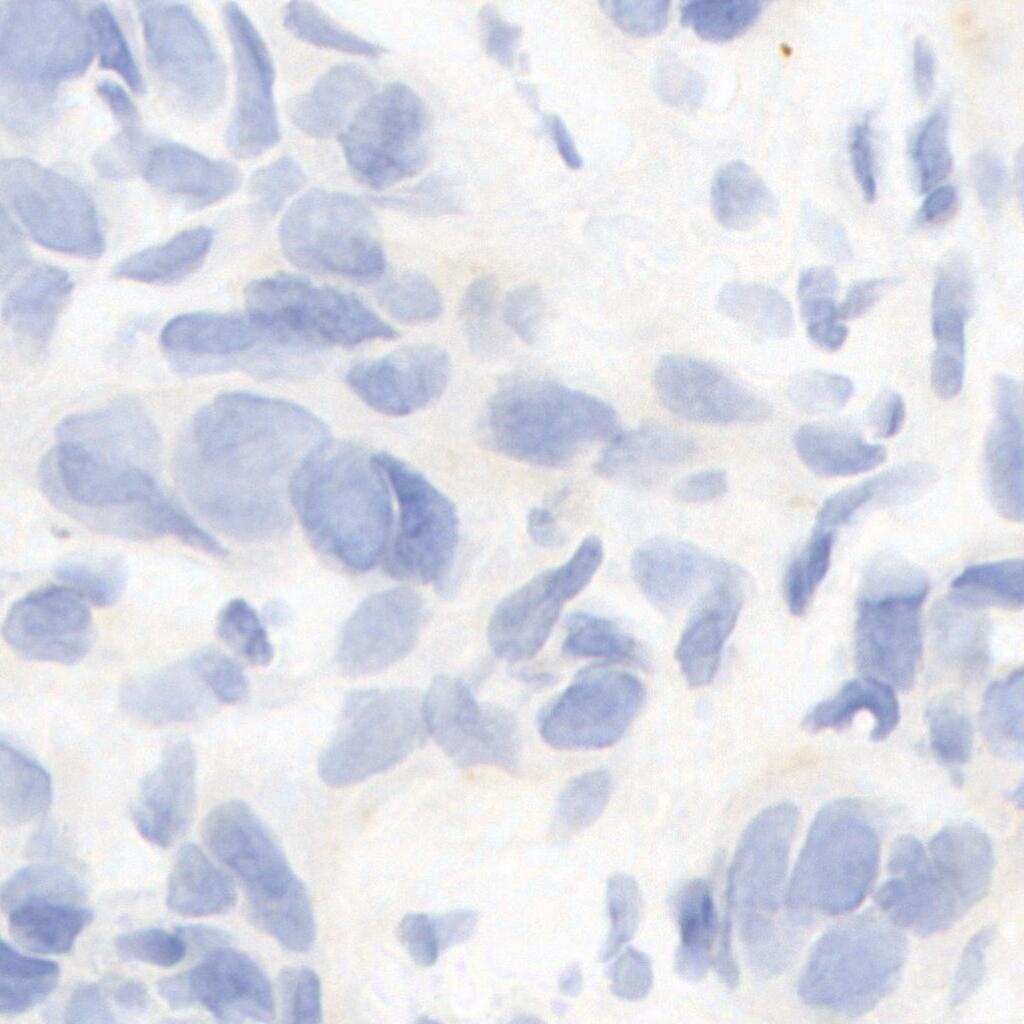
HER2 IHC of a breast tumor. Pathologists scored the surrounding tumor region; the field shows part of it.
Region's HER2 IHC score: 0
Interpretation: negative